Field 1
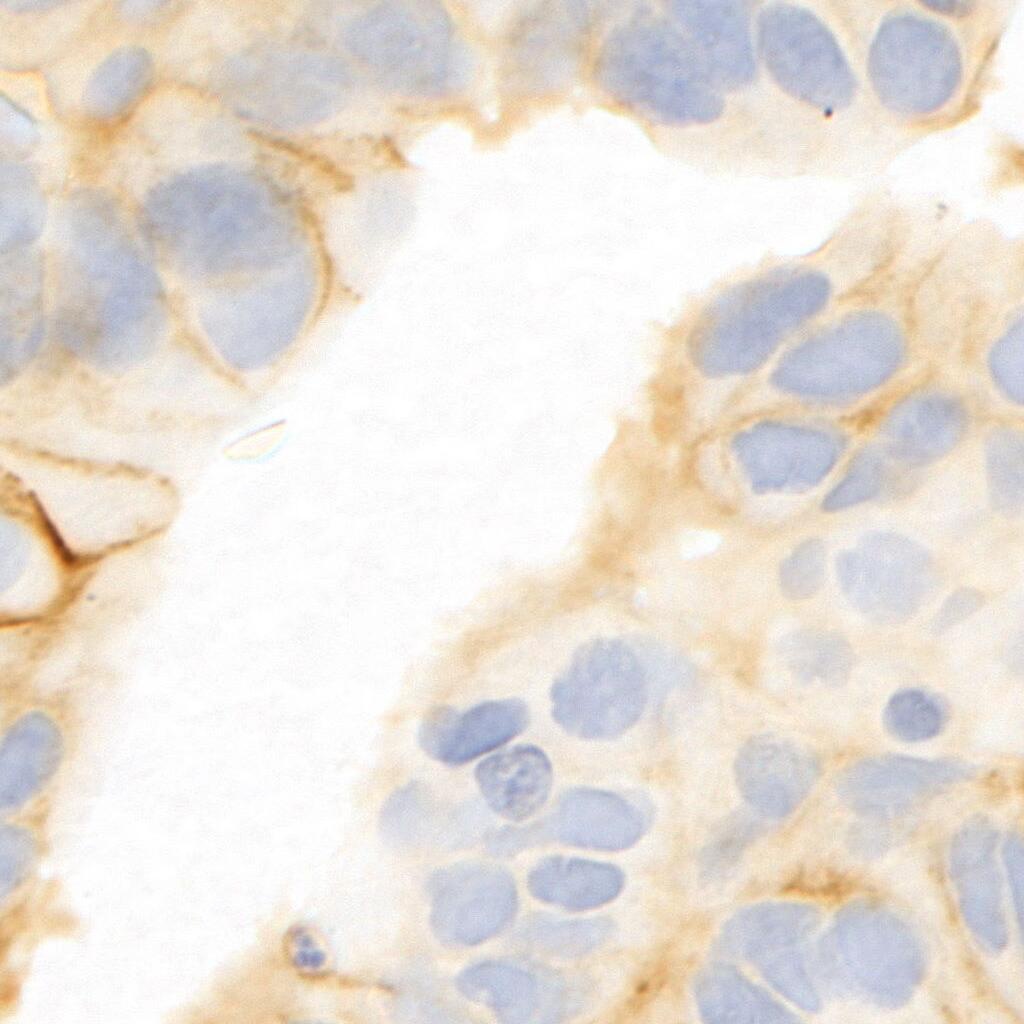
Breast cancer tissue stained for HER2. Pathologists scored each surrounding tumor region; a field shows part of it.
{"region_her2_ihc_score": "1+", "interpretation": "negative"}
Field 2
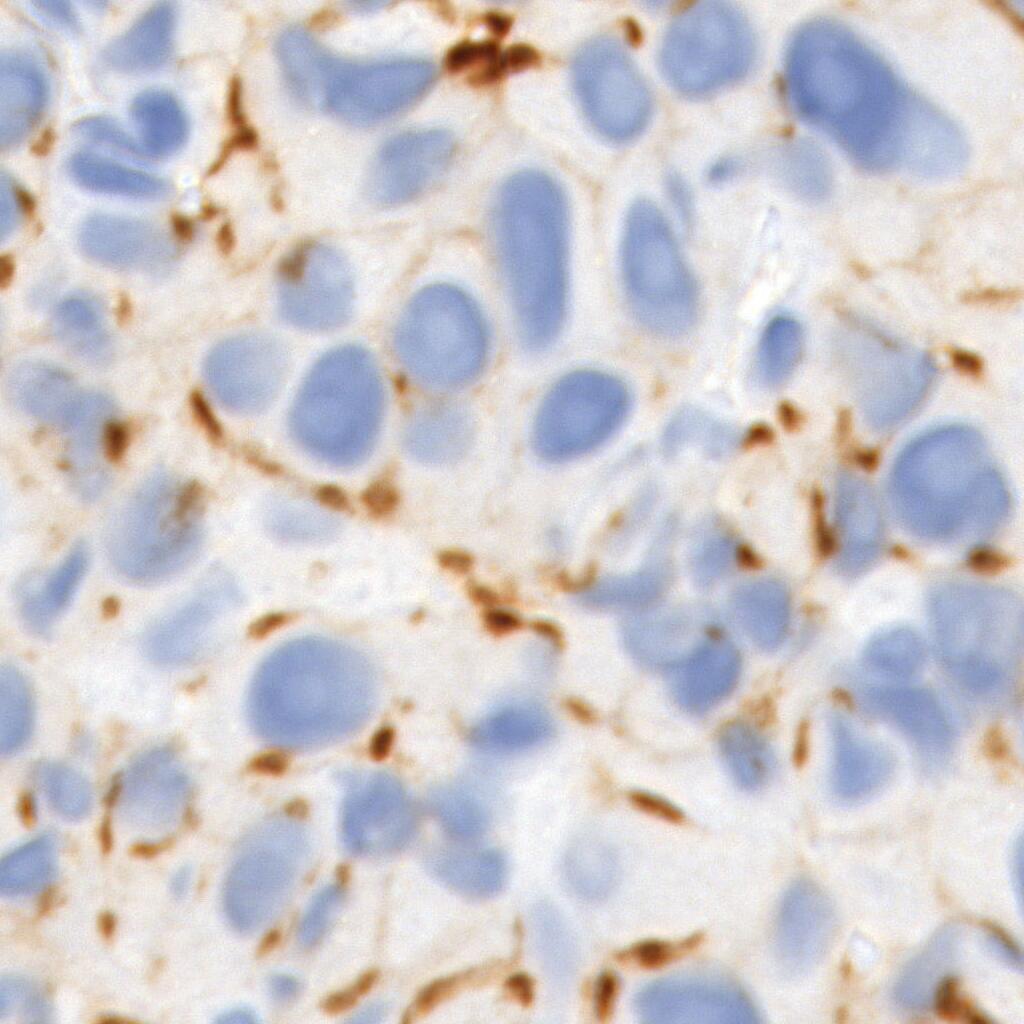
{"region_her2_ihc_score": "1+", "interpretation": "negative"}